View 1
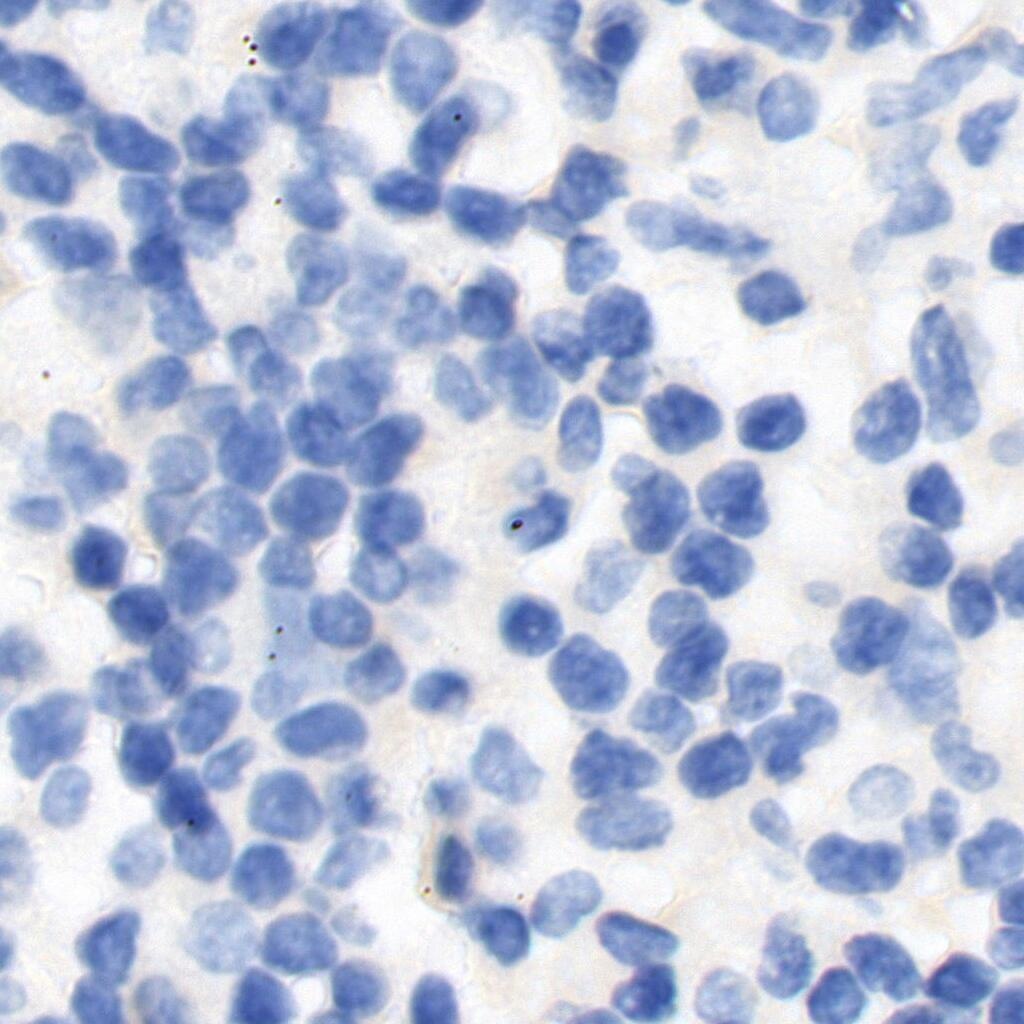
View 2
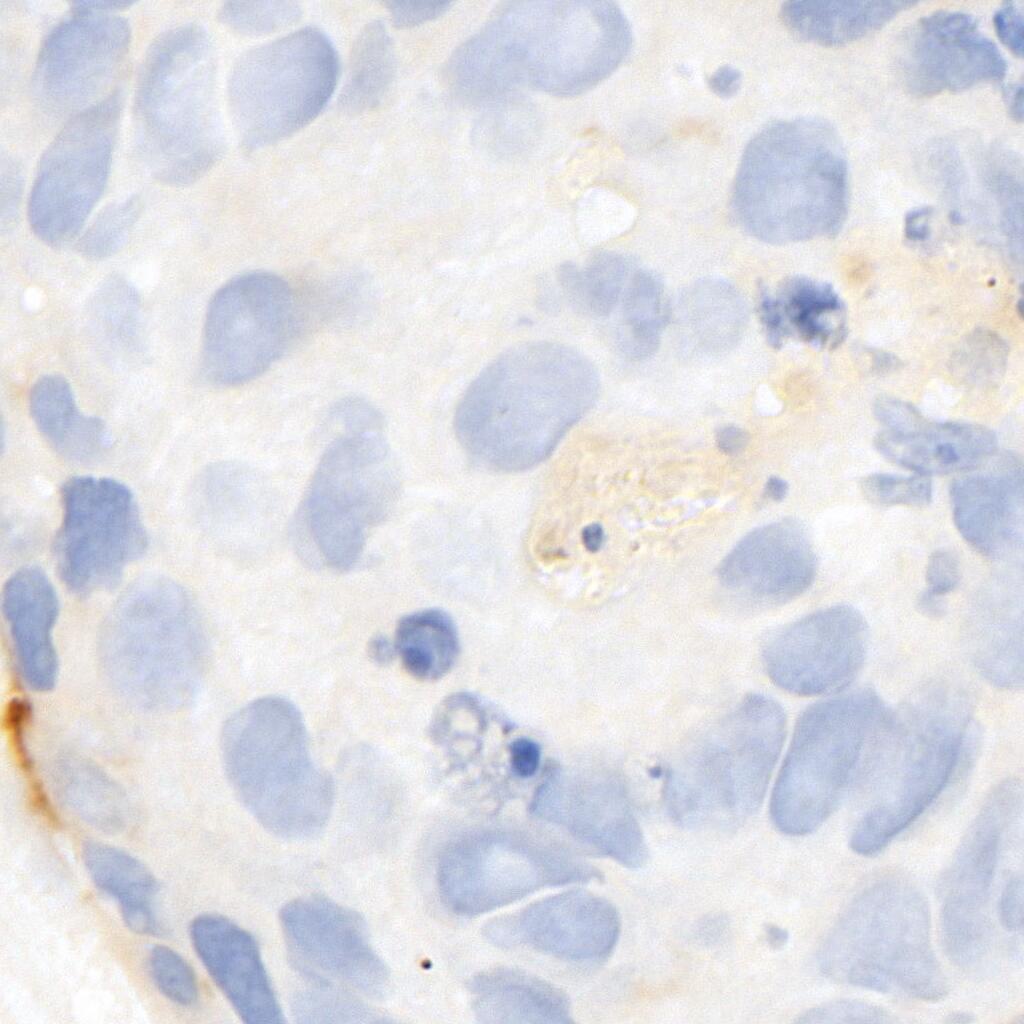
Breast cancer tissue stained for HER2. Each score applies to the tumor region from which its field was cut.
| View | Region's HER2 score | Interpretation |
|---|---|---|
| 1 | 0 | negative |
| 2 | 0 | negative |